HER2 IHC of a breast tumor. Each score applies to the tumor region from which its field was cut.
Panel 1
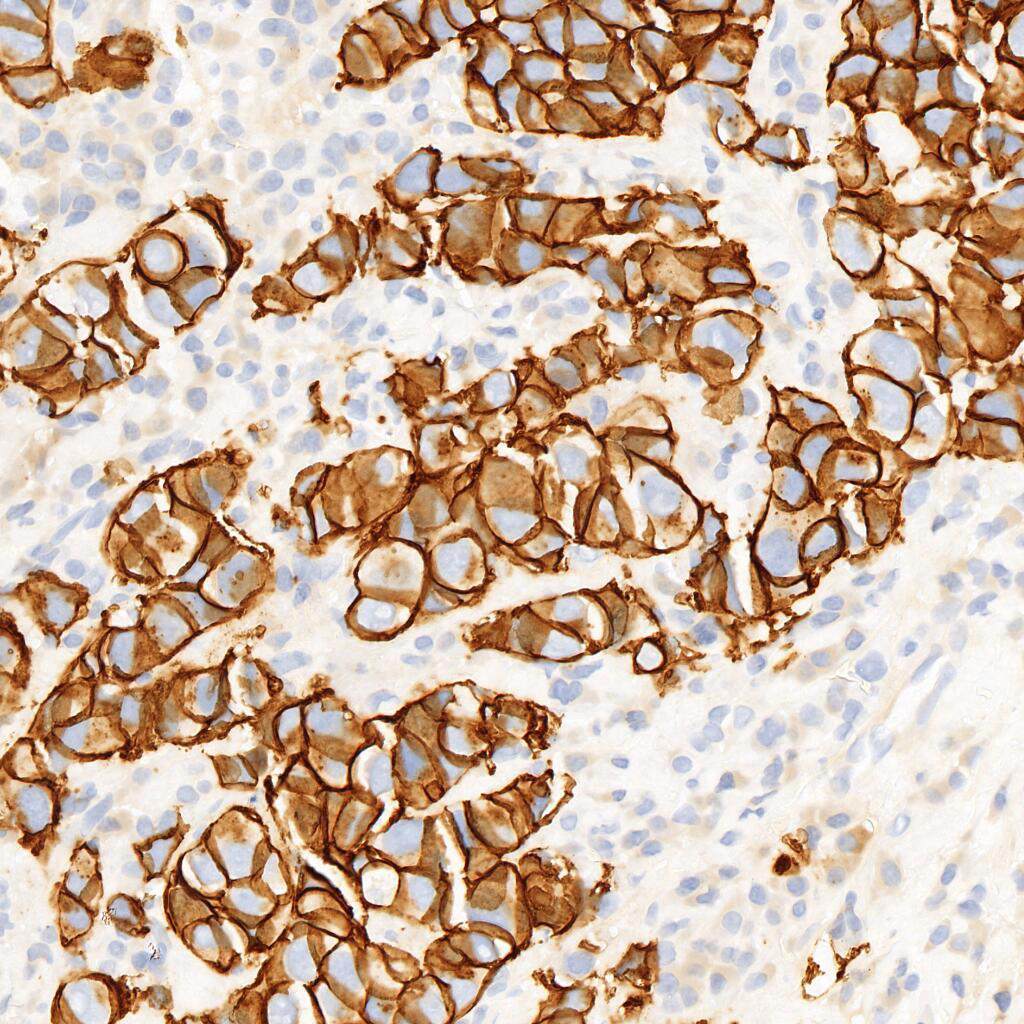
IHC score of the tumor region: 3+, positive.
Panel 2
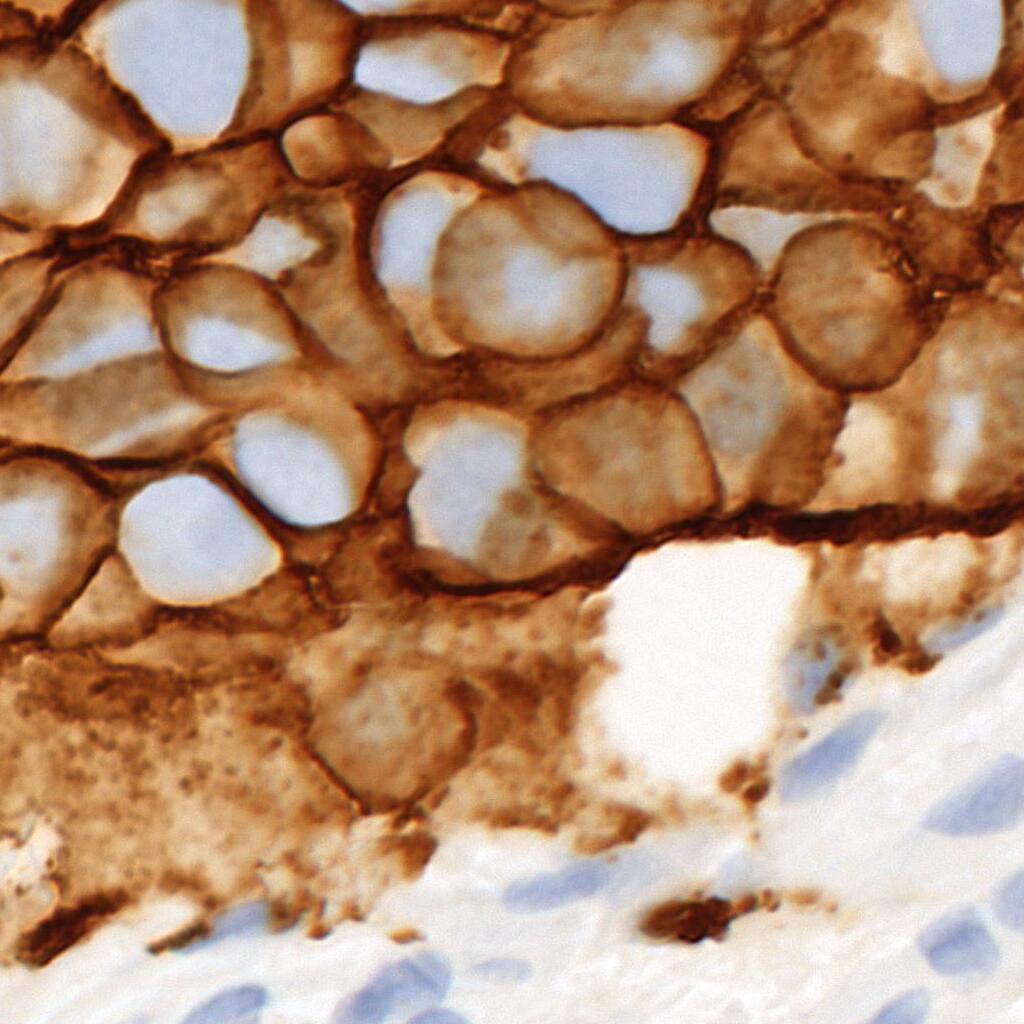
HER2 score of the region: 3+, positive.
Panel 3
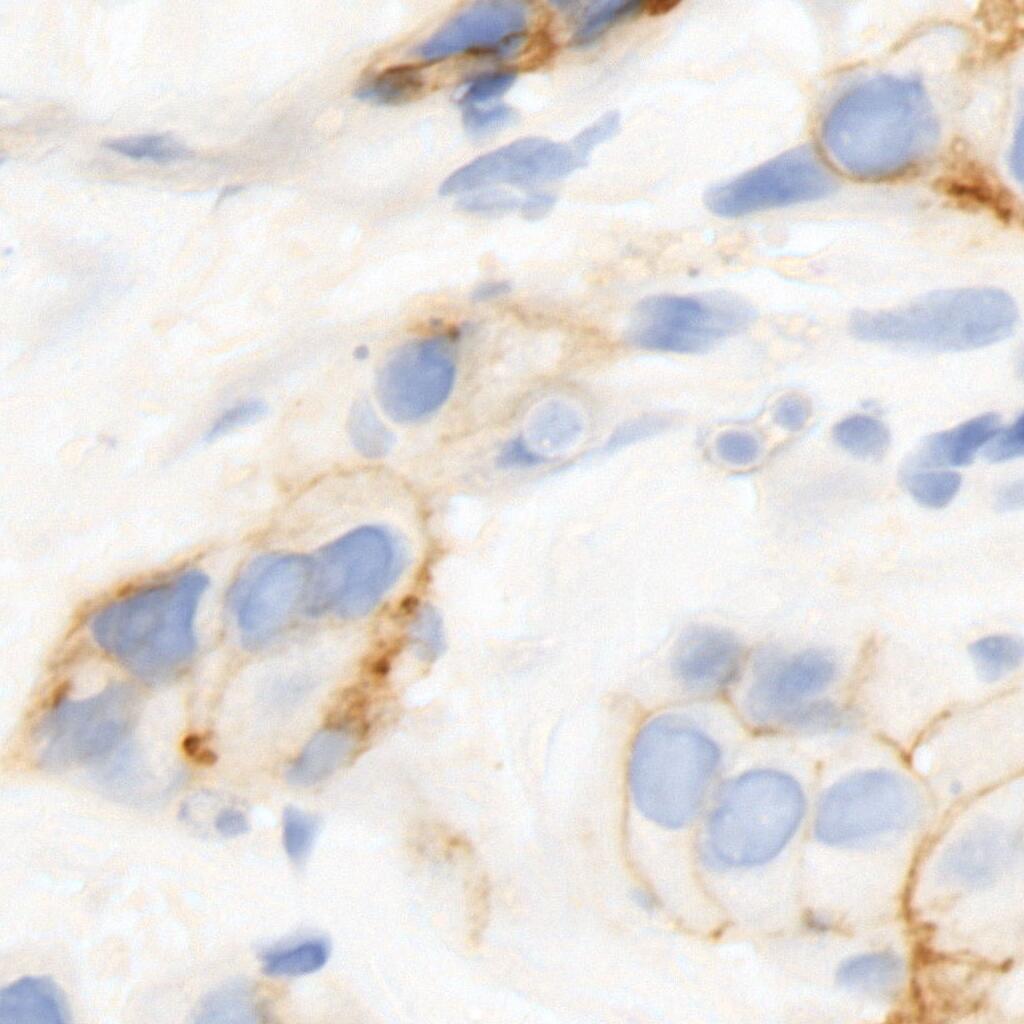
IHC score of the tumor region: 1+, negative.
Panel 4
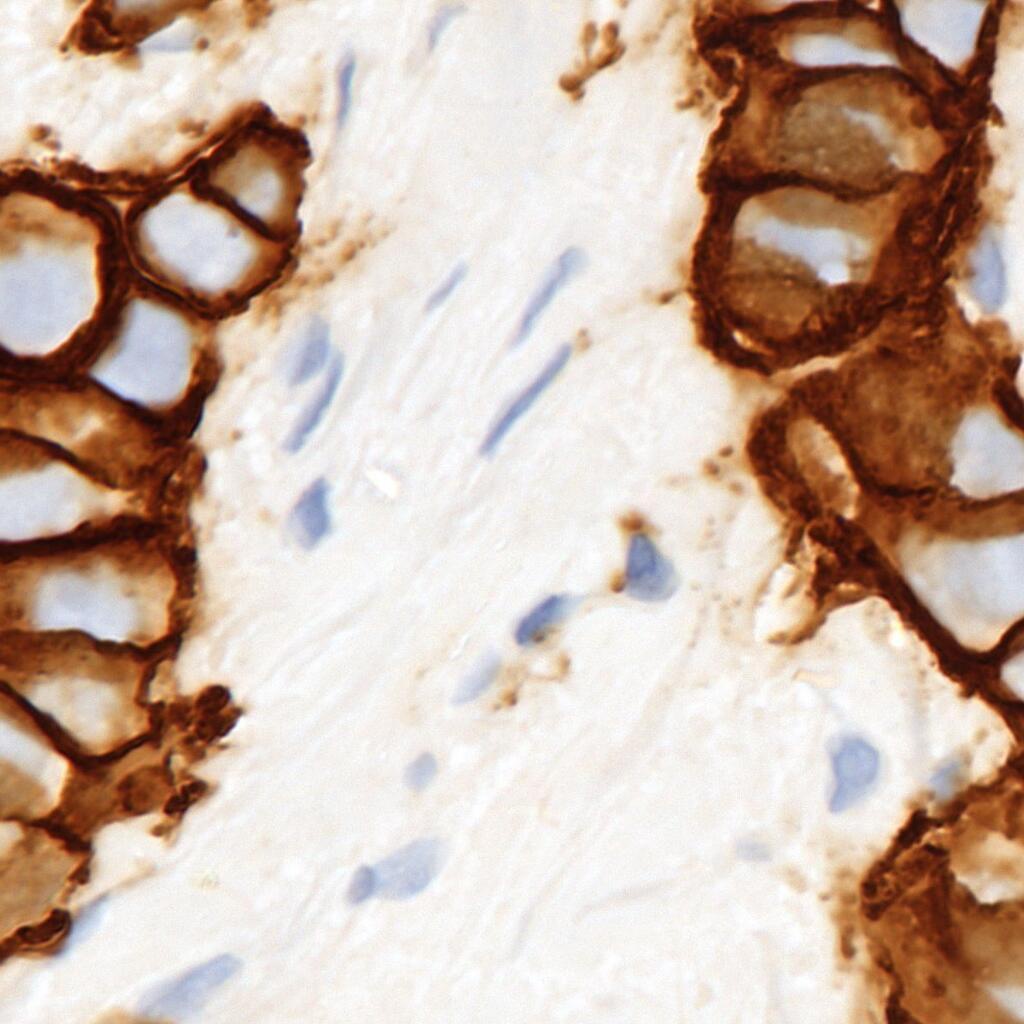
The region scores 3+, which is positive.